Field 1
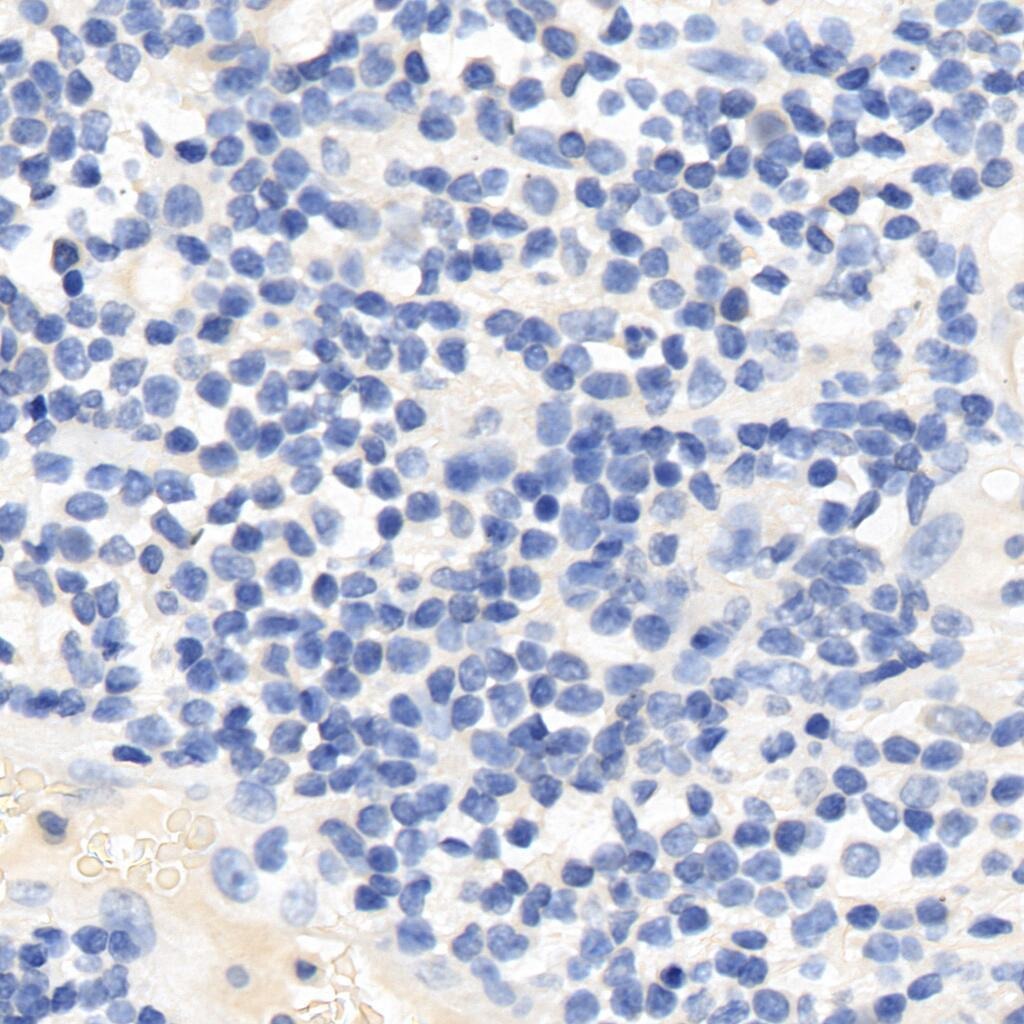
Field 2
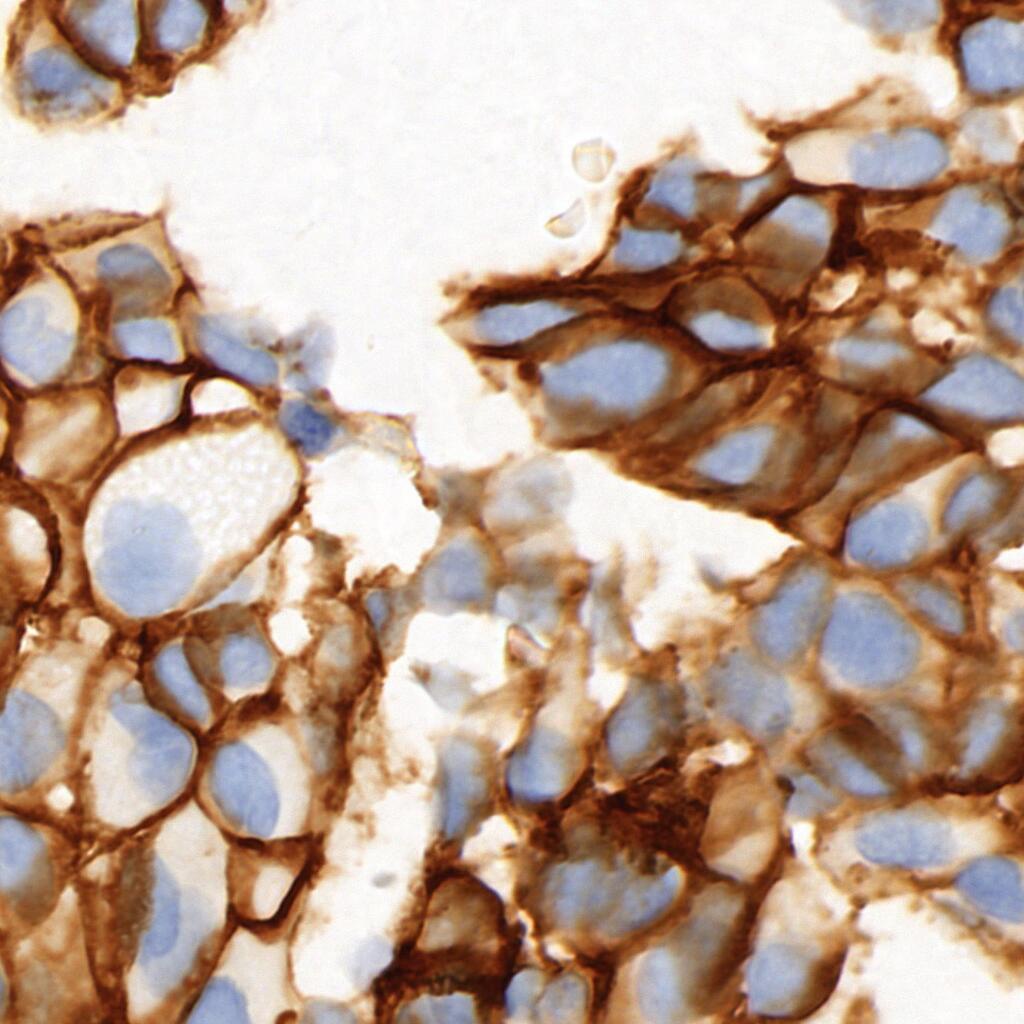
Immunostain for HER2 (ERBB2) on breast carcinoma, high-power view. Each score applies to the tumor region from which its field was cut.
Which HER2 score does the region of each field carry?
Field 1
The region is negative for HER2 by immunohistochemistry (score 0).
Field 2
The region scores 3+, a score defined as strong, complete circumferential membrane staining in more than 10% of tumor cells. The result is positive.